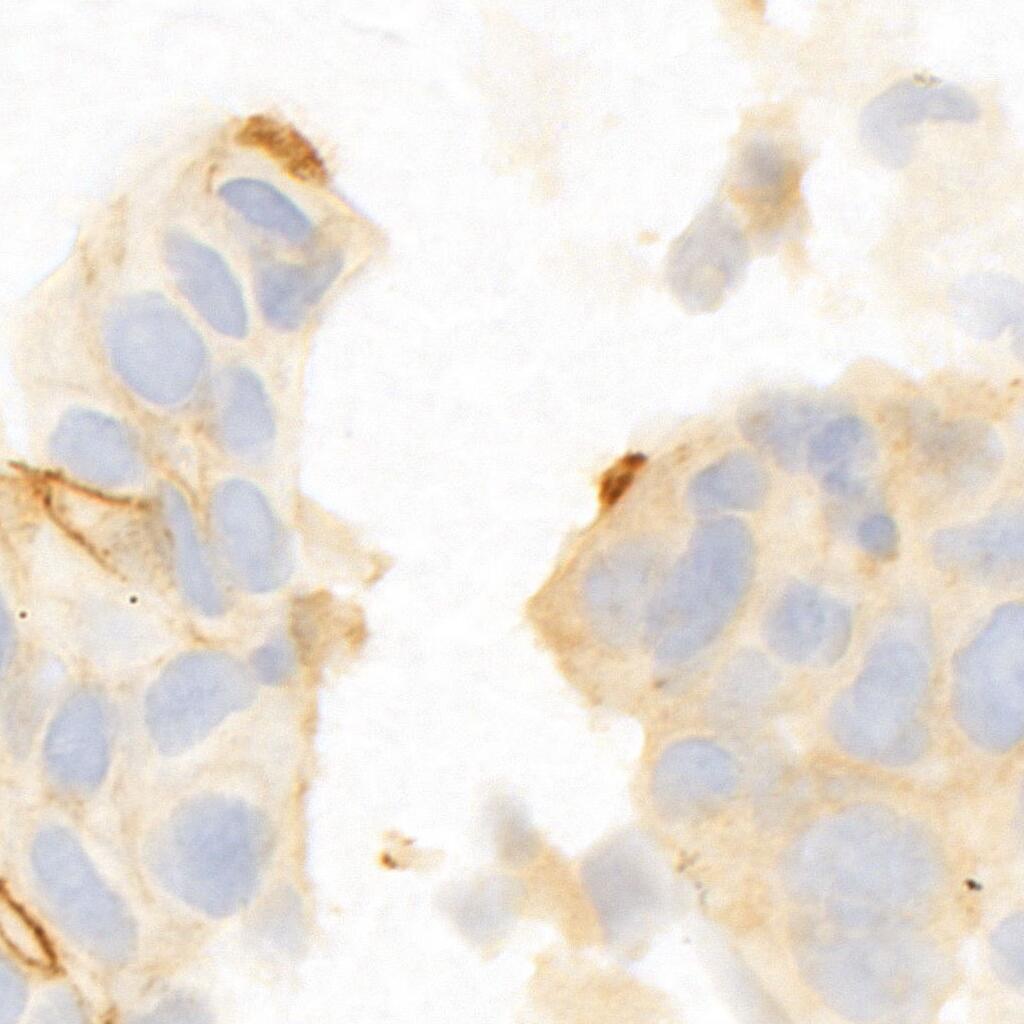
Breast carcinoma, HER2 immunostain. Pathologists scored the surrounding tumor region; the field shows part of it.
The region scores 1+, which is negative.